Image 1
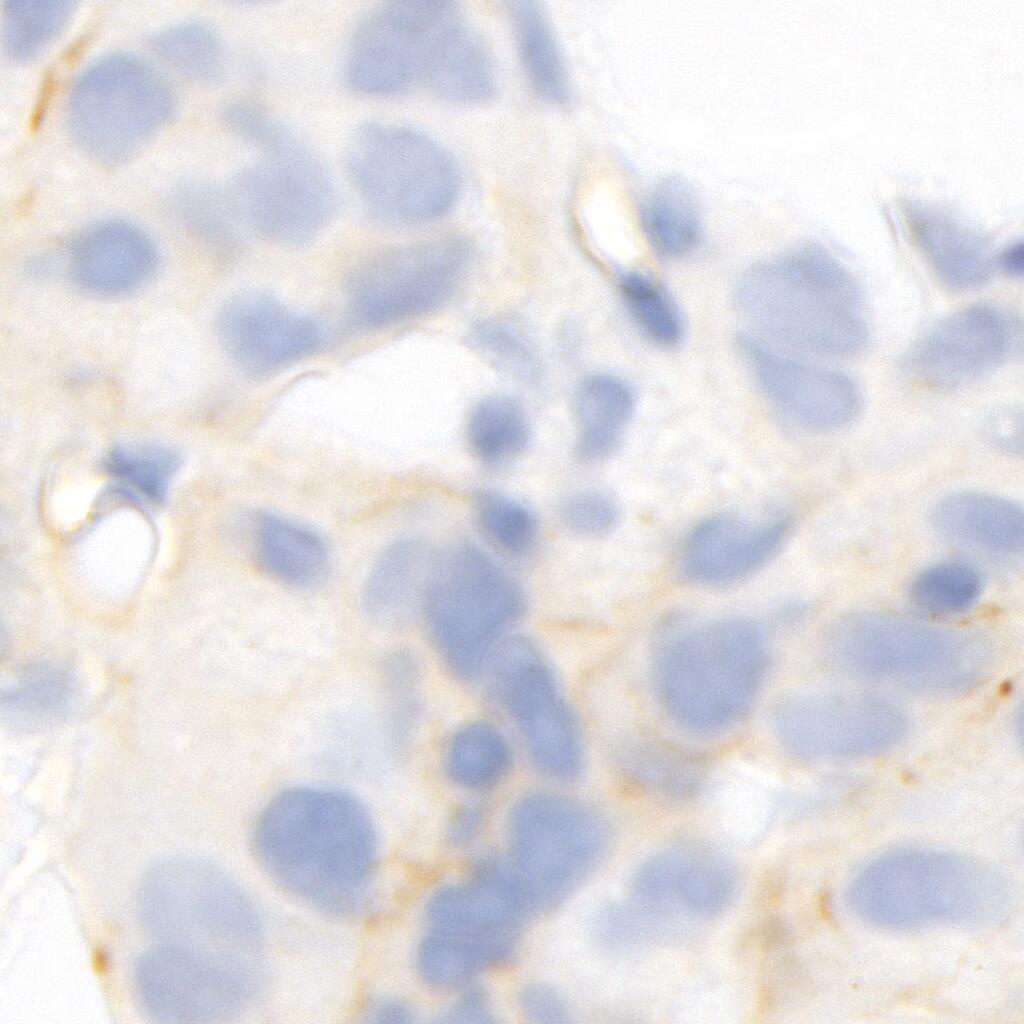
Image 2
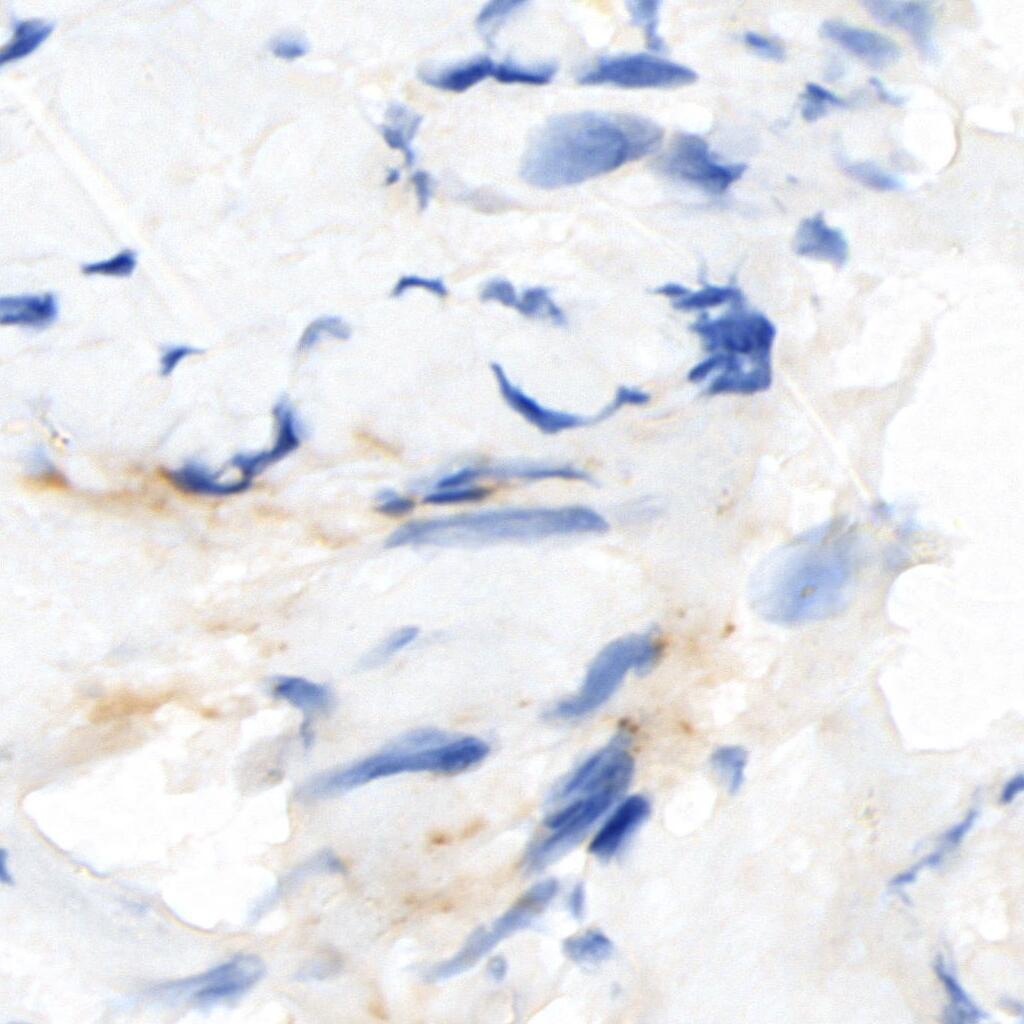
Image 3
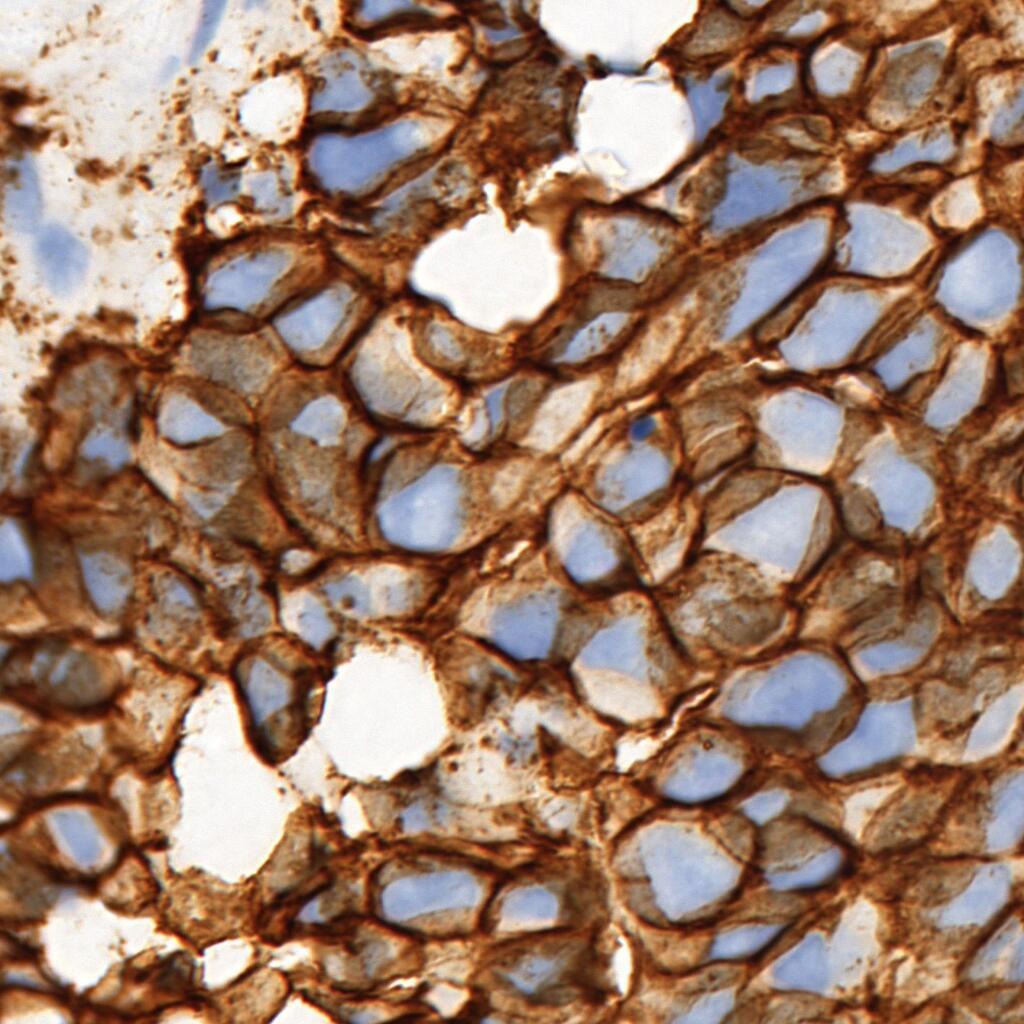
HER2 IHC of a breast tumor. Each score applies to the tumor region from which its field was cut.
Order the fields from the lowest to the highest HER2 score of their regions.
Image 2 (0), Image 1 (1+), Image 3 (3+).
Image 1: negative.
Image 2: negative.
Image 3: positive.